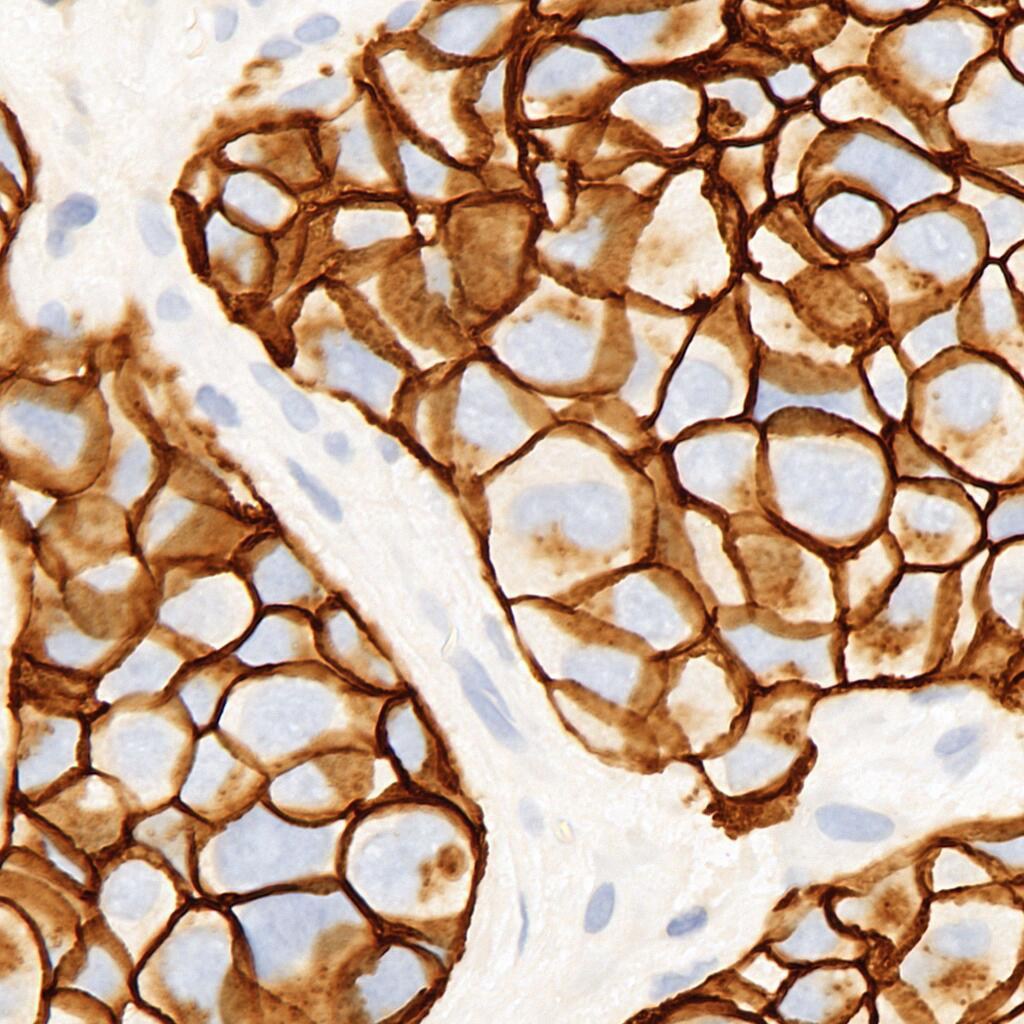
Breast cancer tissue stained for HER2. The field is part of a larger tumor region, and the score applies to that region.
Region's HER2 IHC score: 3+
Interpretation: positive